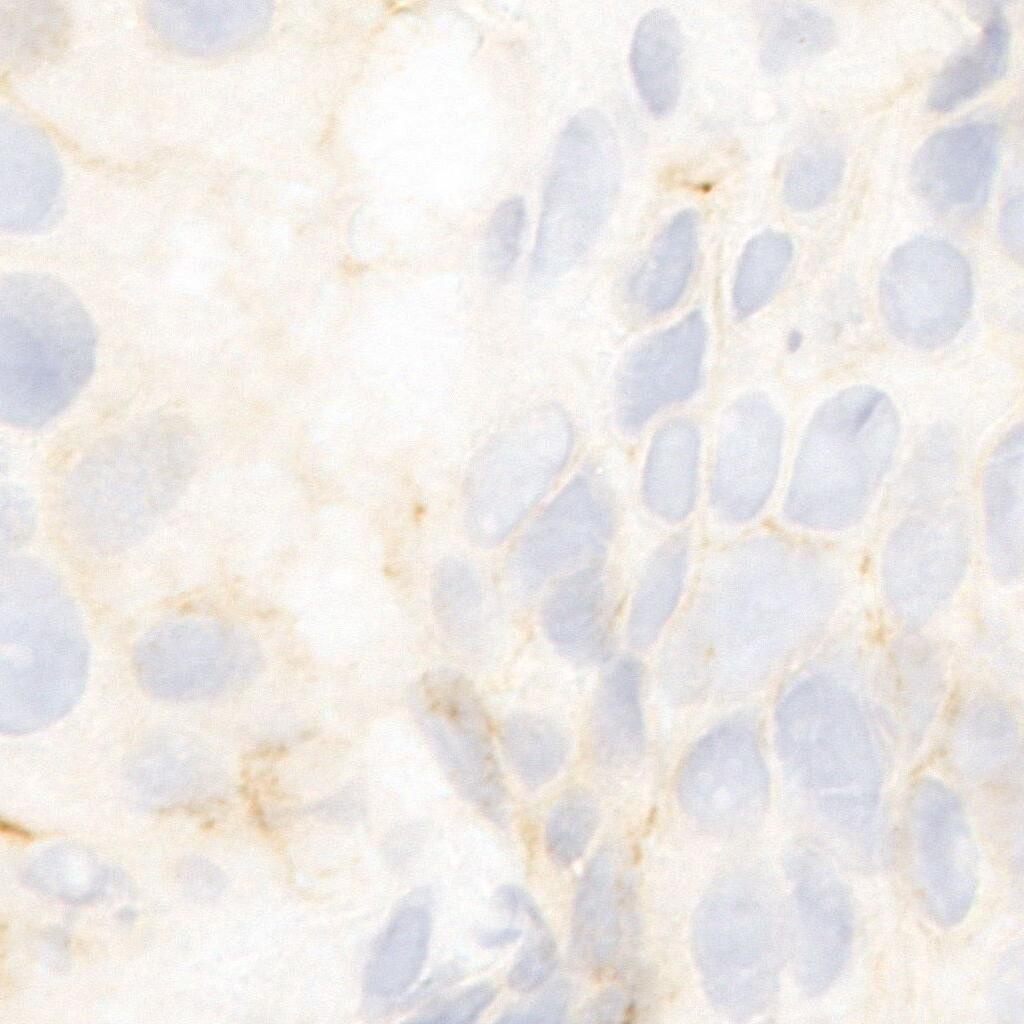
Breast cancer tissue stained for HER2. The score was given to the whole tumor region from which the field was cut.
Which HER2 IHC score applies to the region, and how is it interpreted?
The region is negative for HER2 by immunohistochemistry (score 1+).